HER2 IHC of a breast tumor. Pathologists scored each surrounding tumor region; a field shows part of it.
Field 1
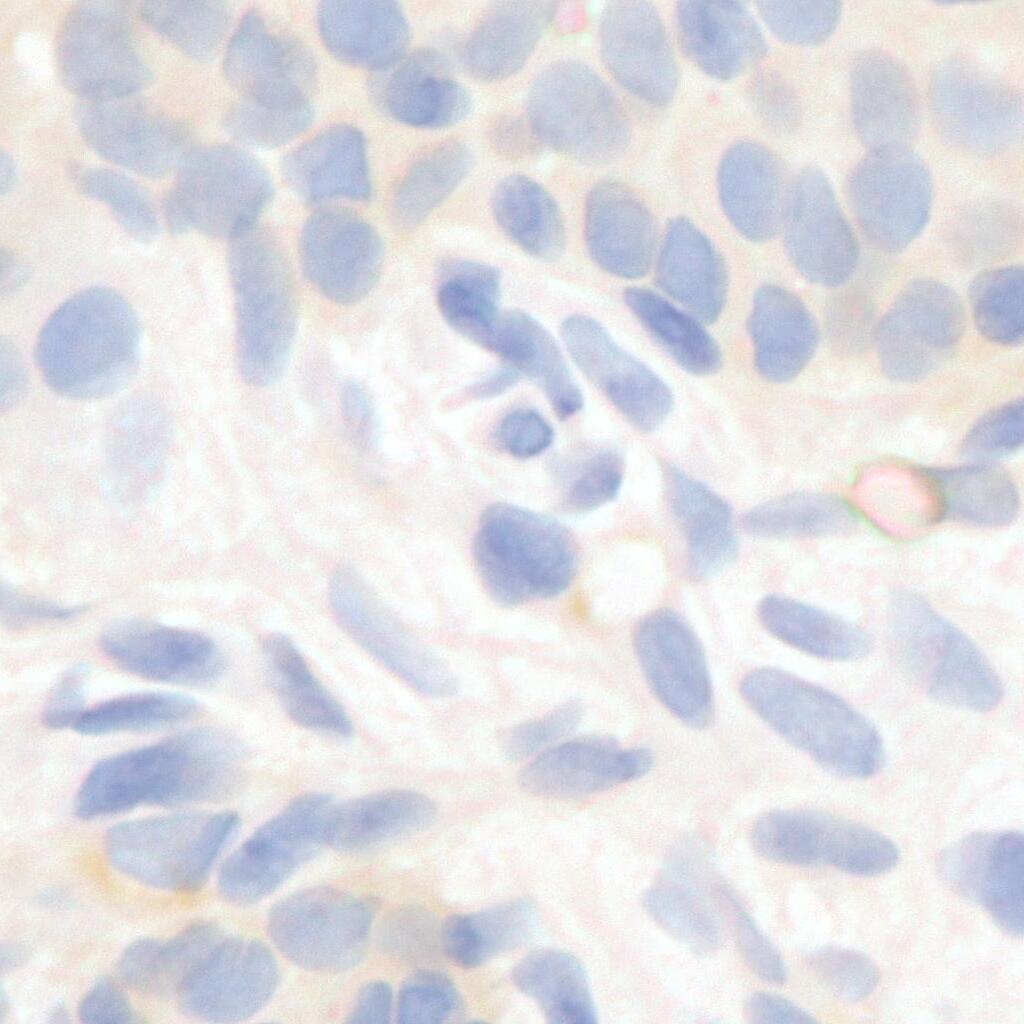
HER2 score of the region: 0
Interpretation: negative
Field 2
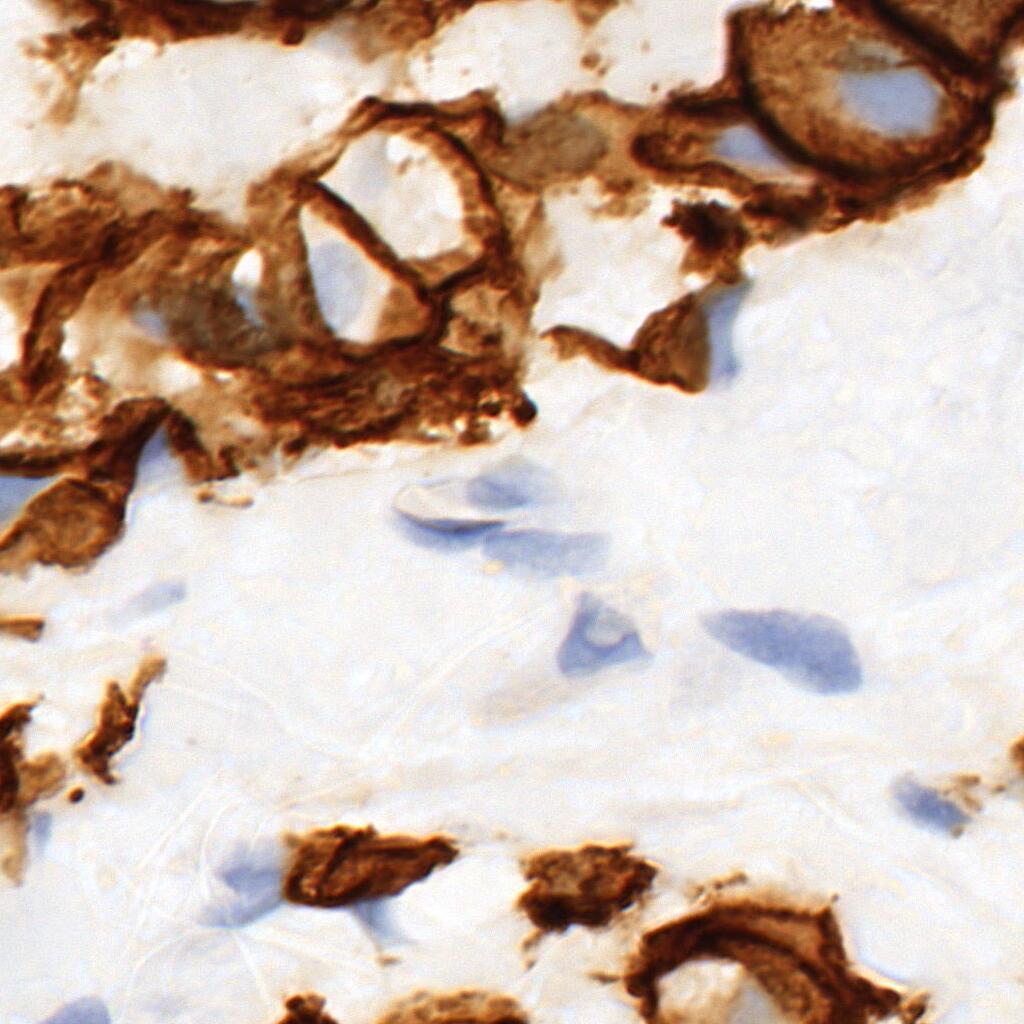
HER2 score of the region: 3+
Interpretation: positive
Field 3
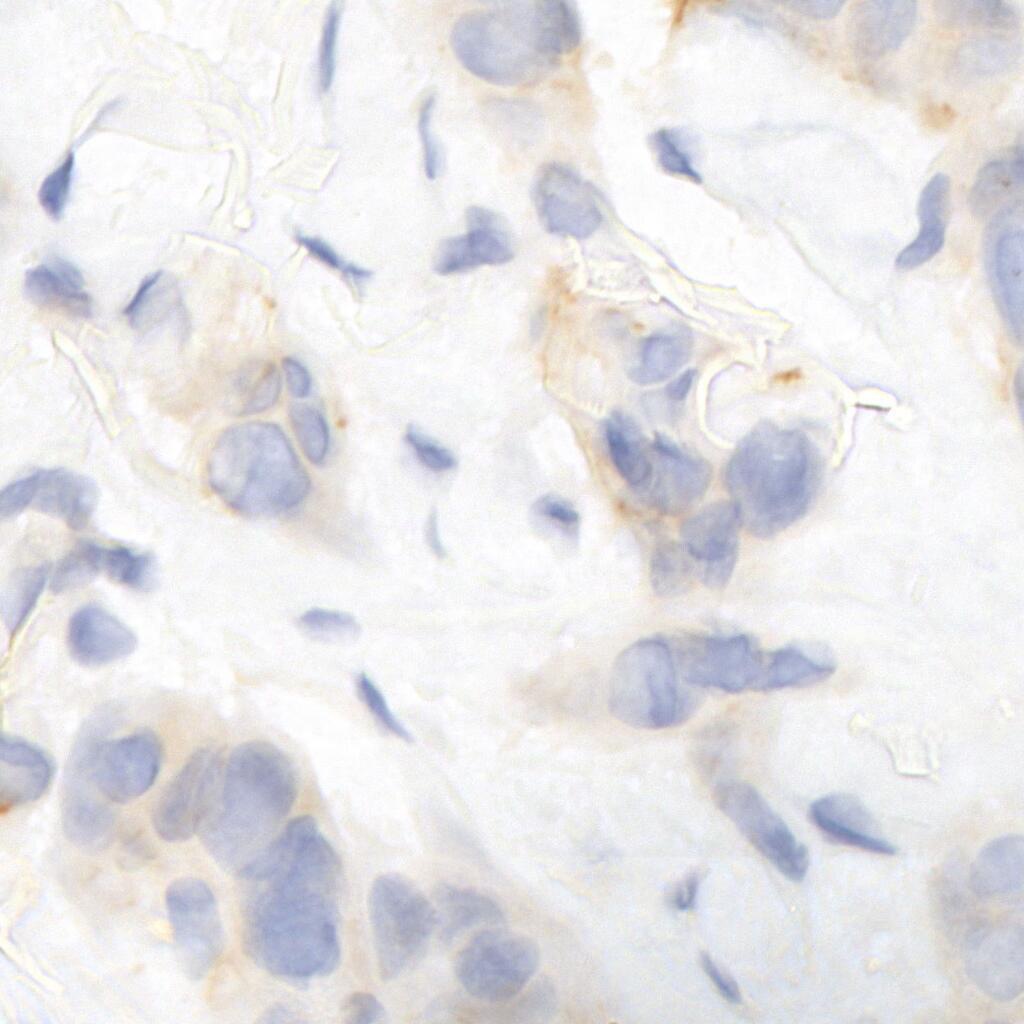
IHC score of the tumor region: 1+
Interpretation: negative